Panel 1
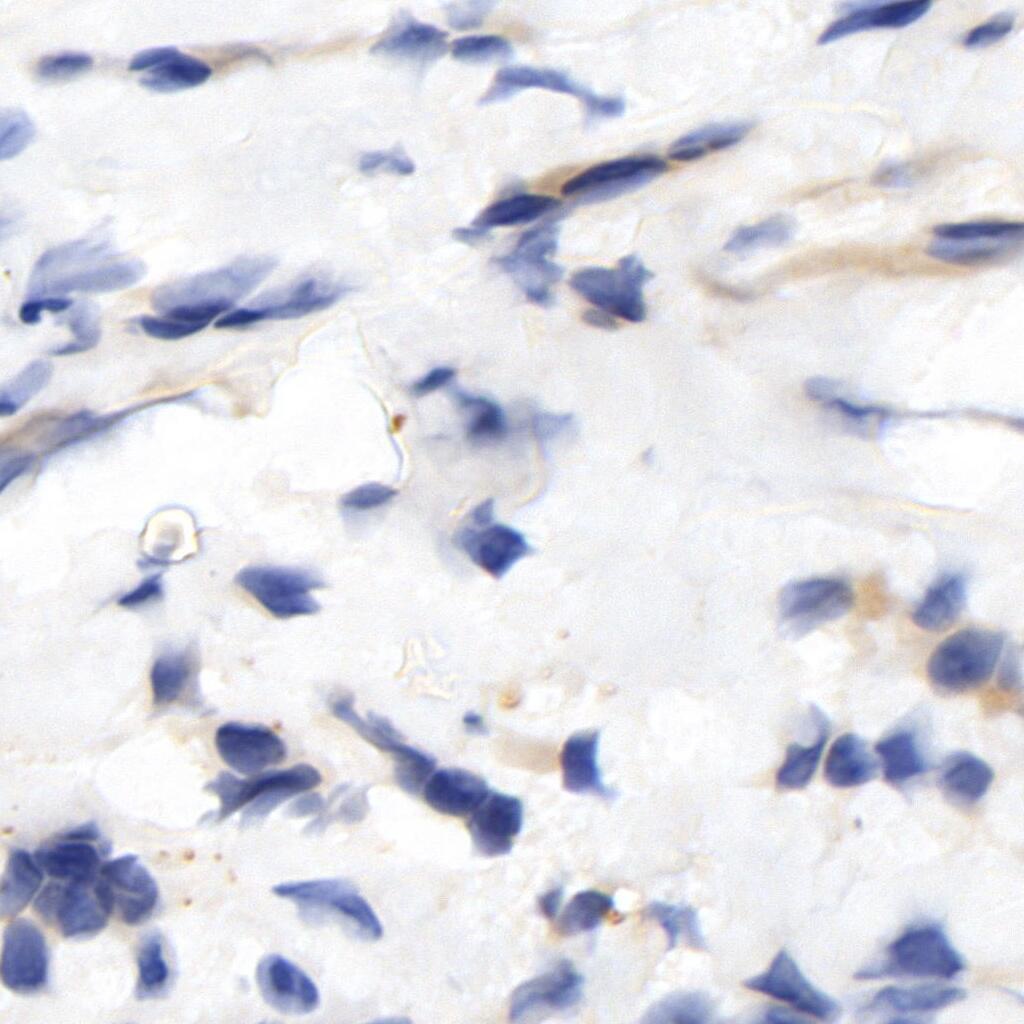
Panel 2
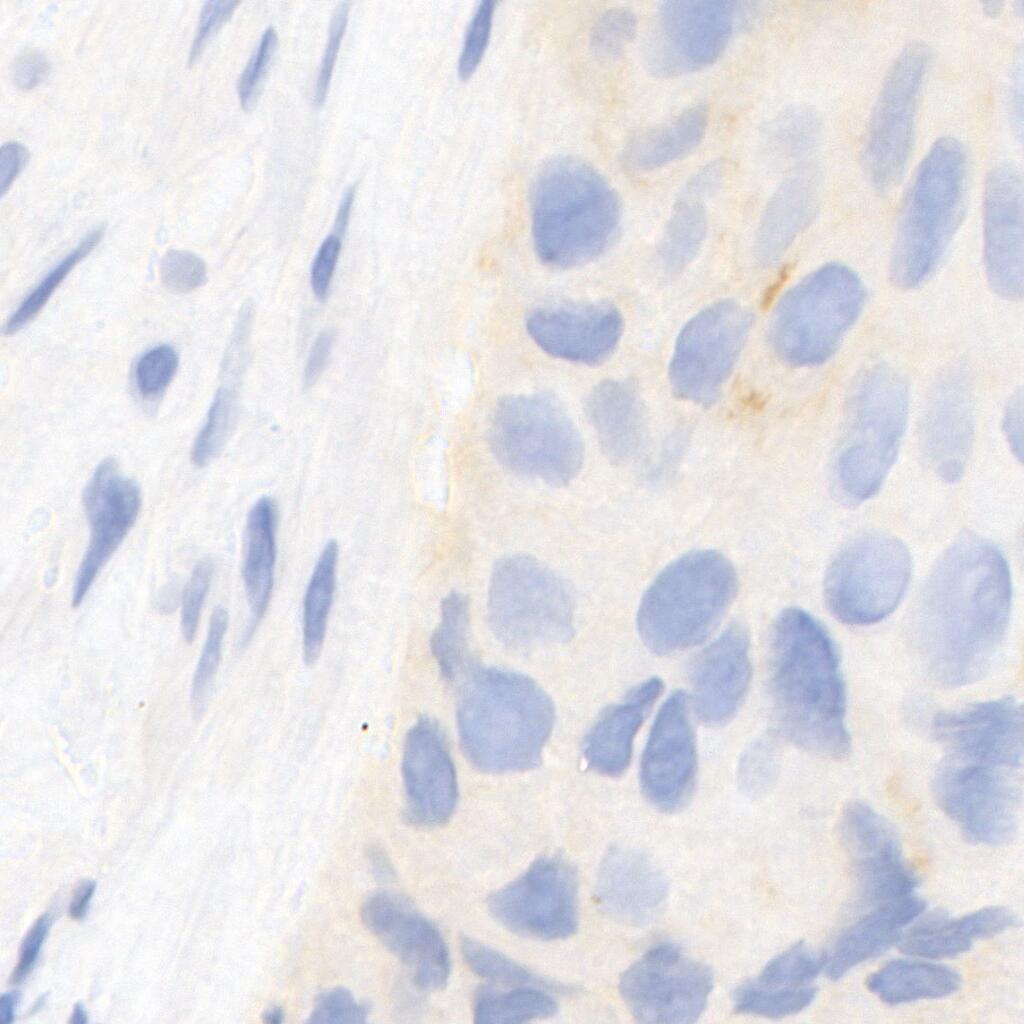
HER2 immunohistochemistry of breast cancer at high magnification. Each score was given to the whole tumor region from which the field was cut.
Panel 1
HER2 score of the region: 0
Interpretation: negative
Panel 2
HER2 score of the region: 0
Interpretation: negative